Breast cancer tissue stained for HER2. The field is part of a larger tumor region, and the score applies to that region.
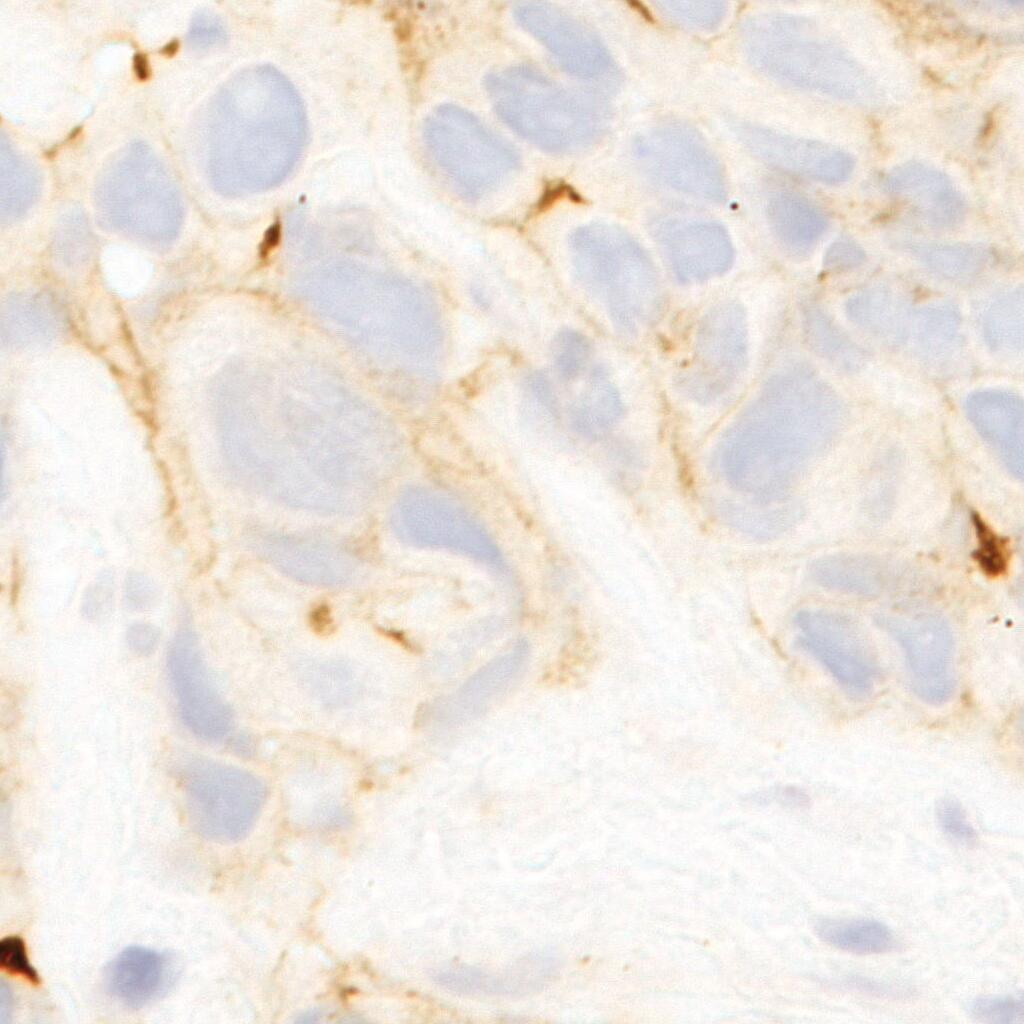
IHC score of the tumor region: 1+
Interpretation: negative